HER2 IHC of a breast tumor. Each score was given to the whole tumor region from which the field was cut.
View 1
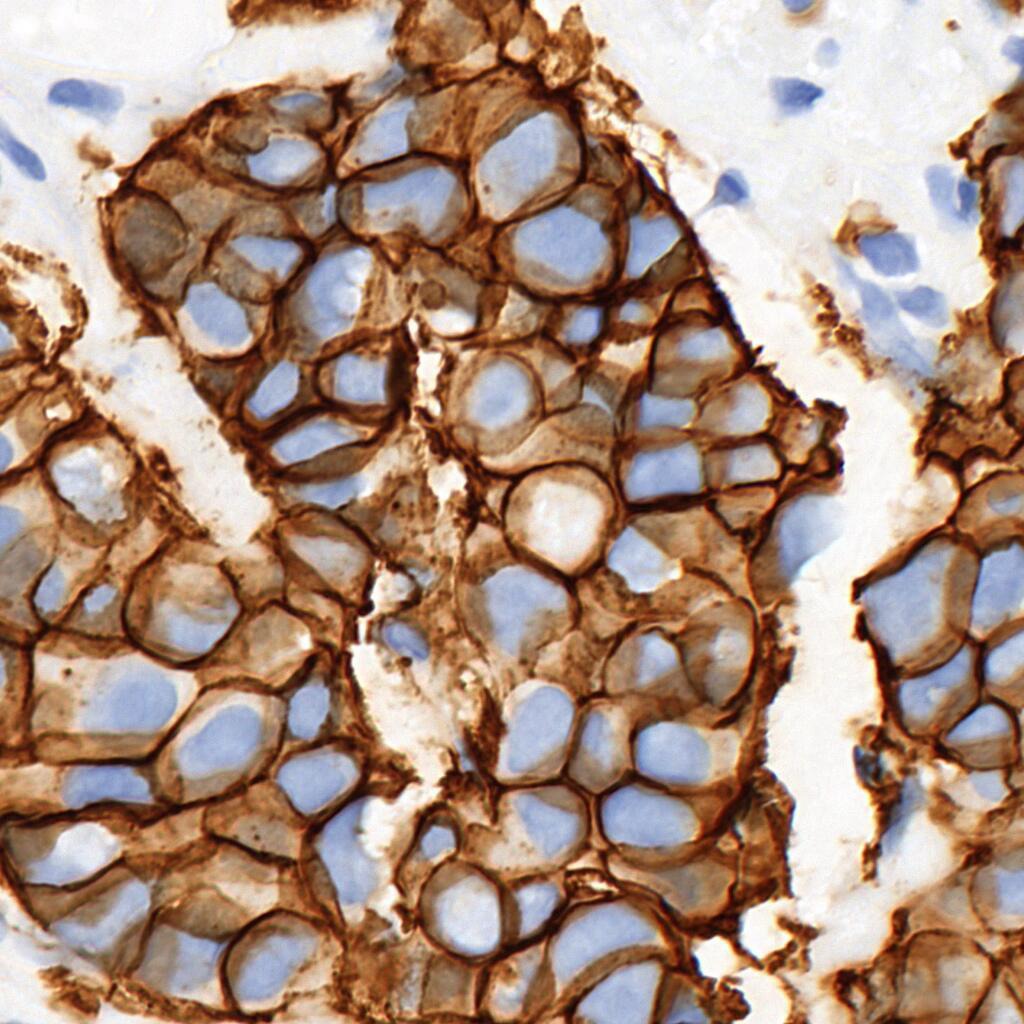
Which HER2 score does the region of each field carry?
The region is positive for HER2 by immunohistochemistry (score 3+).
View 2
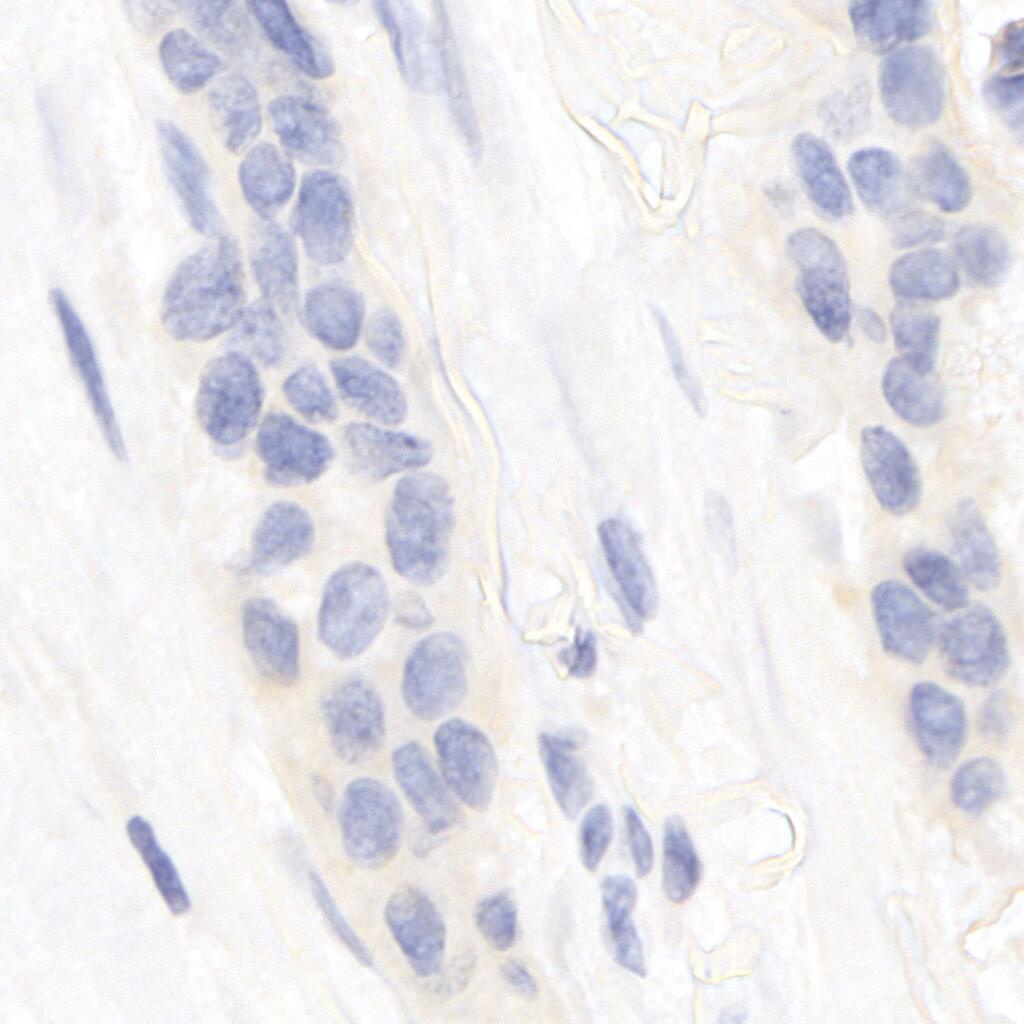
The region scores 0, which is negative.
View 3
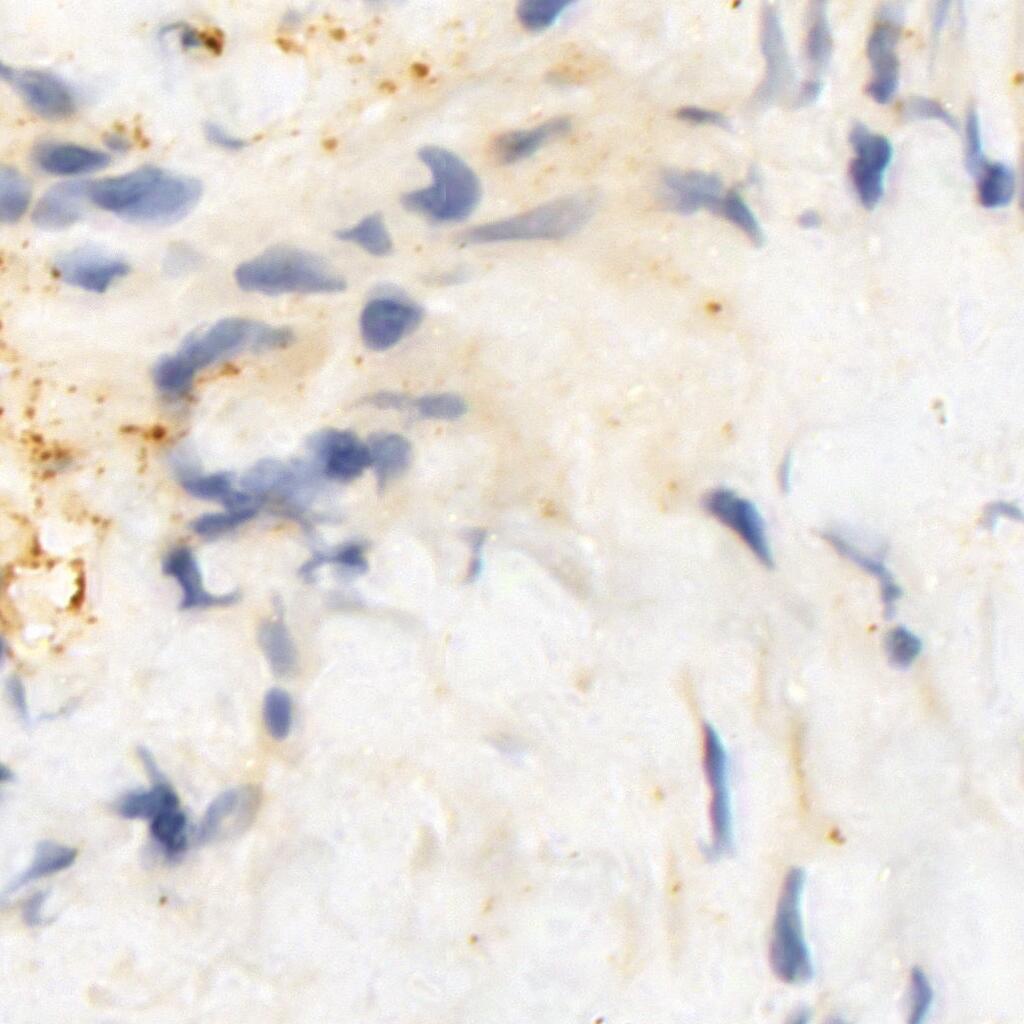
IHC score of the tumor region: 1+ (negative).